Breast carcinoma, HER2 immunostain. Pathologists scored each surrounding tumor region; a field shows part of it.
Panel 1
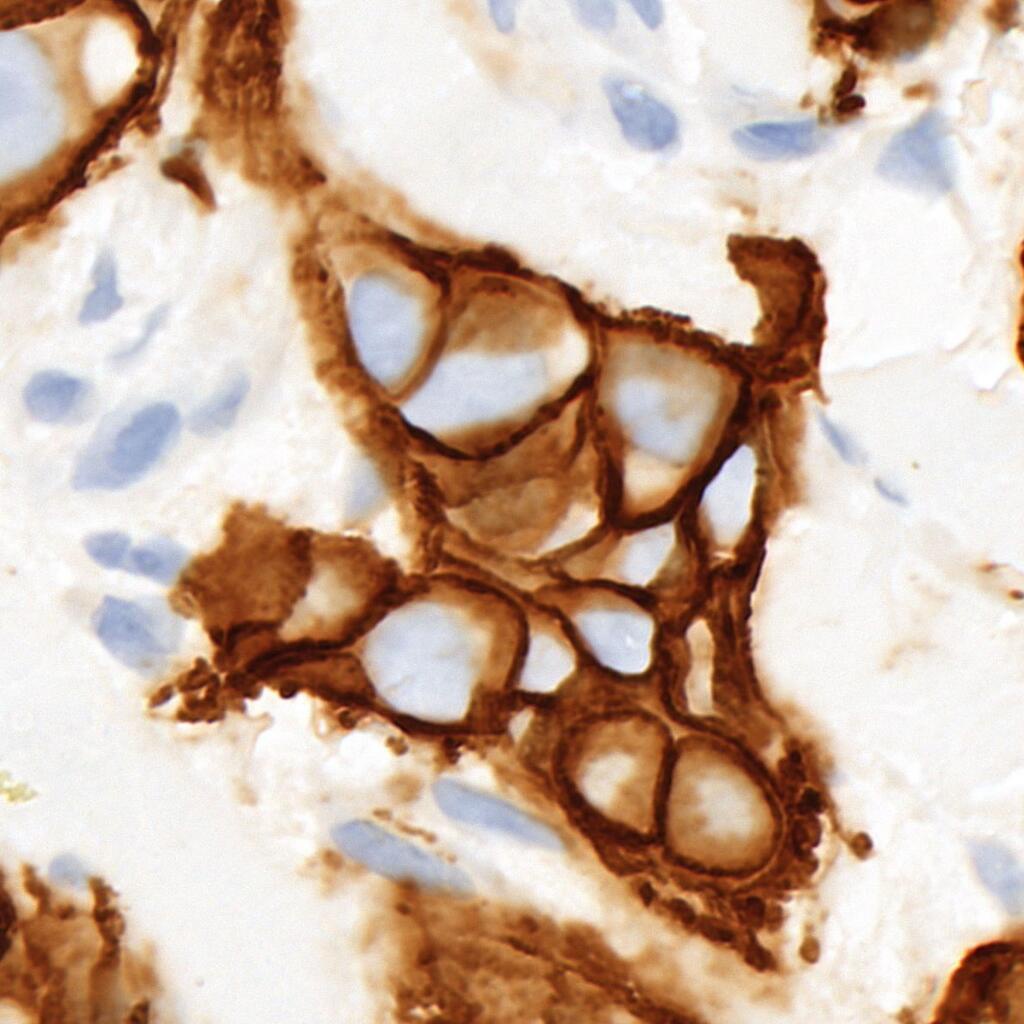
{"region_her2_score": "3+", "interpretation": "positive"}
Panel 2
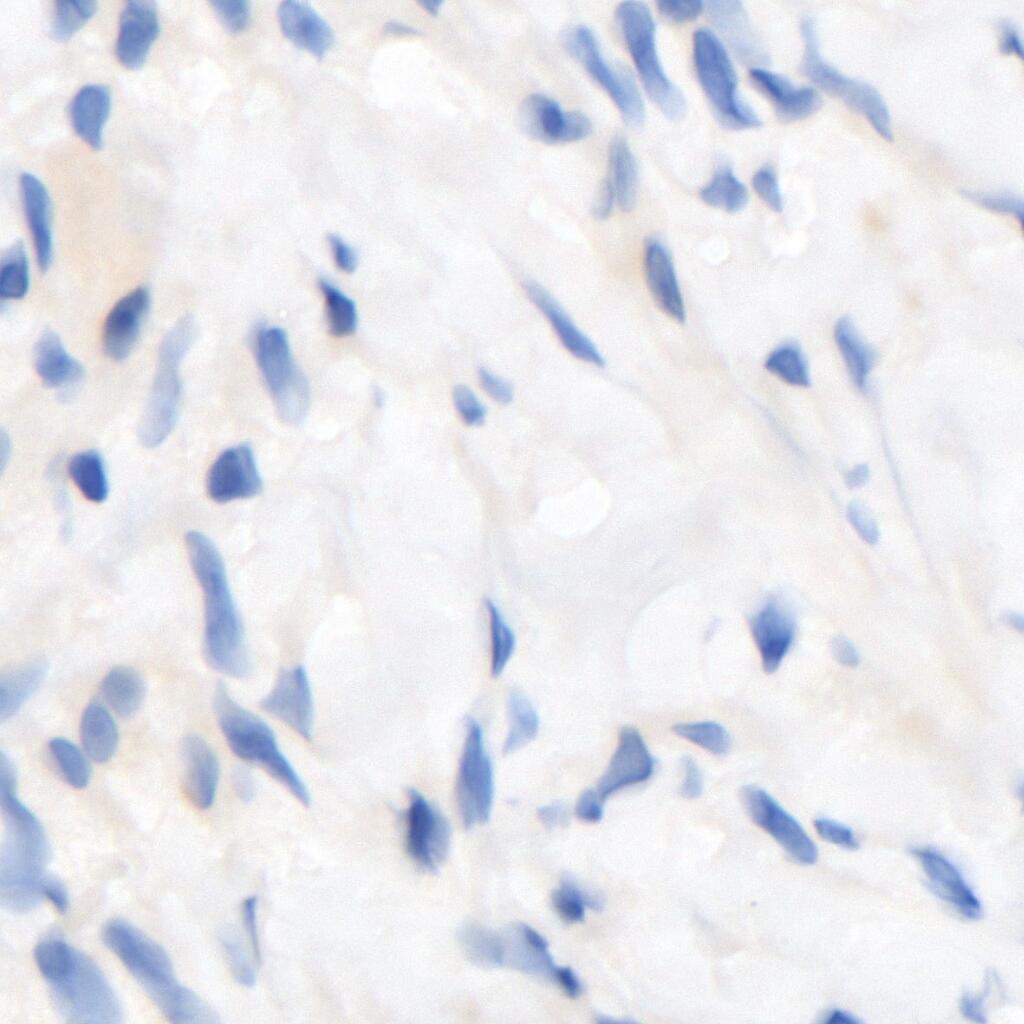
{"region_her2_score": "0", "interpretation": "negative"}
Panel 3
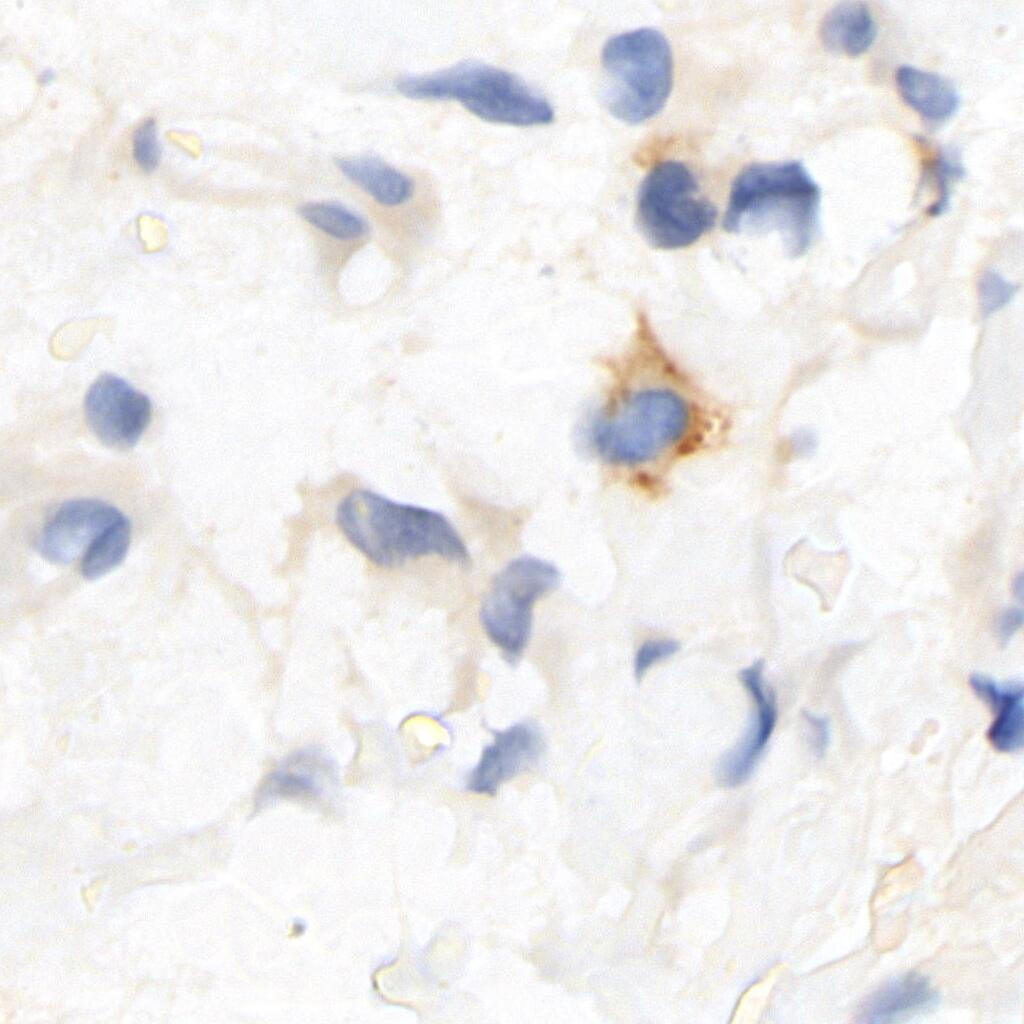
{"region_her2_score": "0", "interpretation": "negative"}
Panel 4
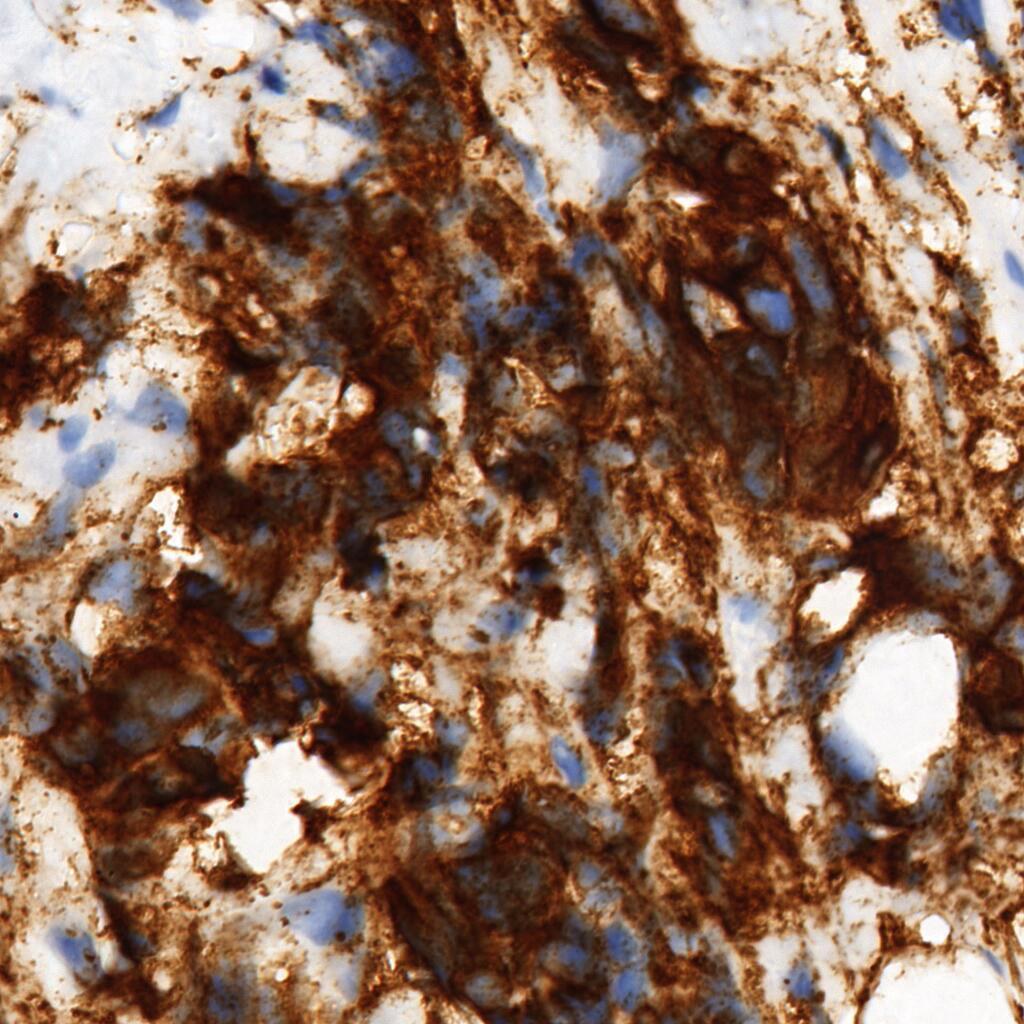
{"region_her2_ihc_score": "3+", "interpretation": "positive"}